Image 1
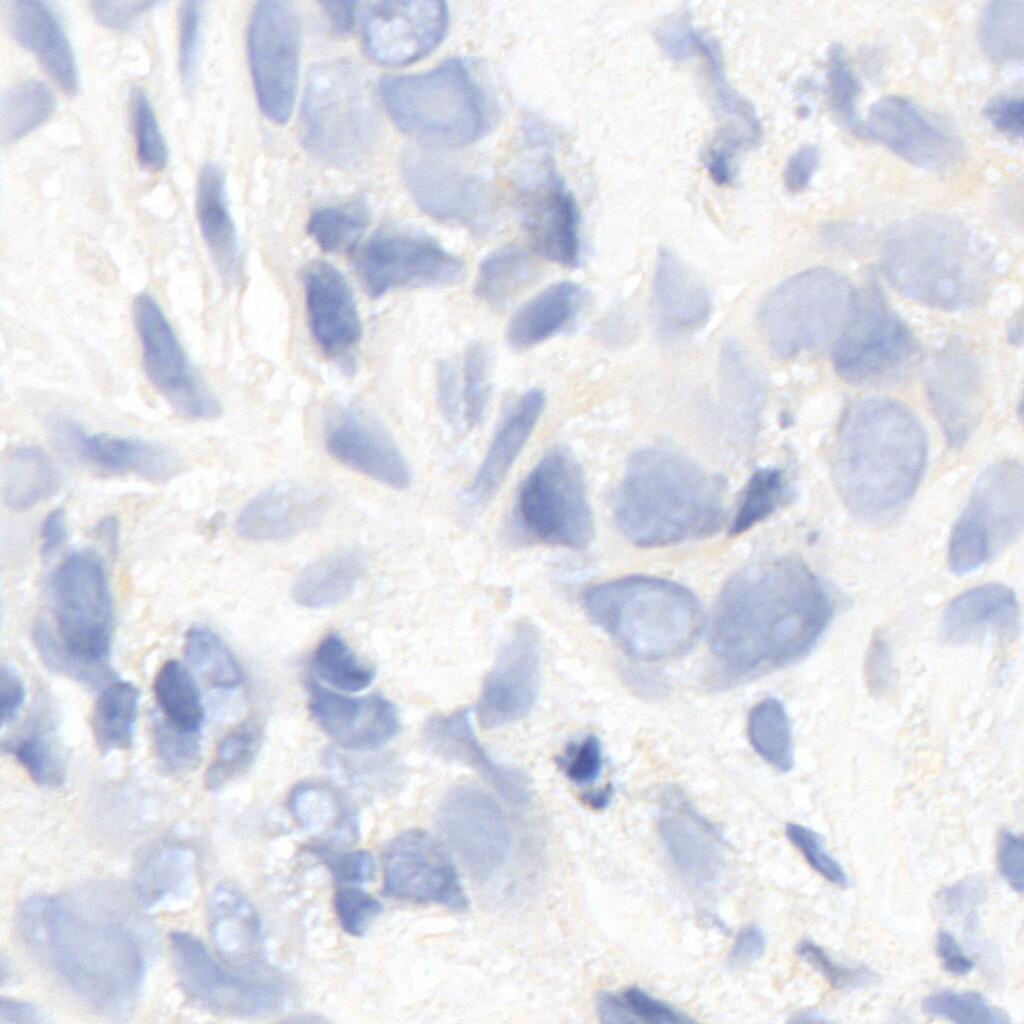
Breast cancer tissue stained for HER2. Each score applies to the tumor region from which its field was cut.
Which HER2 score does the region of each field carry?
The region scores 0, which is negative.
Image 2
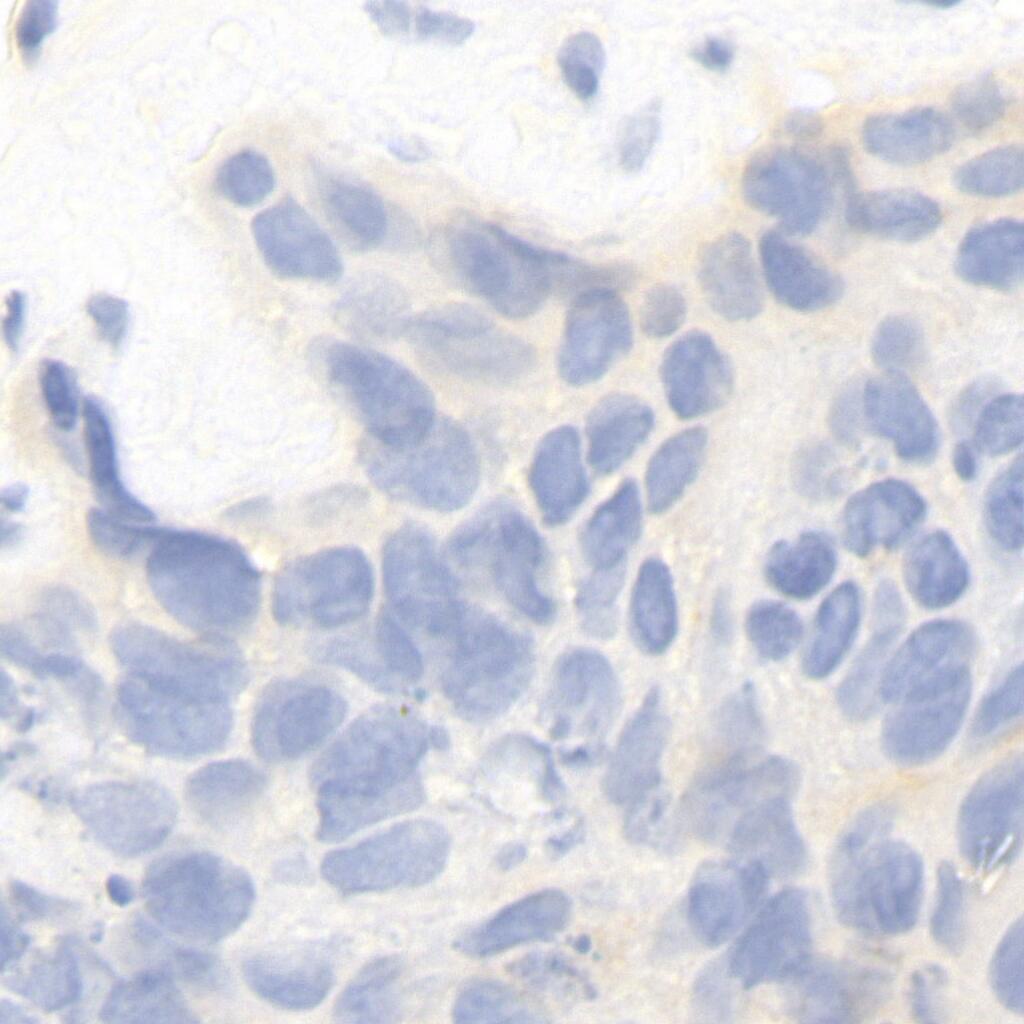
Region's HER2 IHC score: 0 (negative).
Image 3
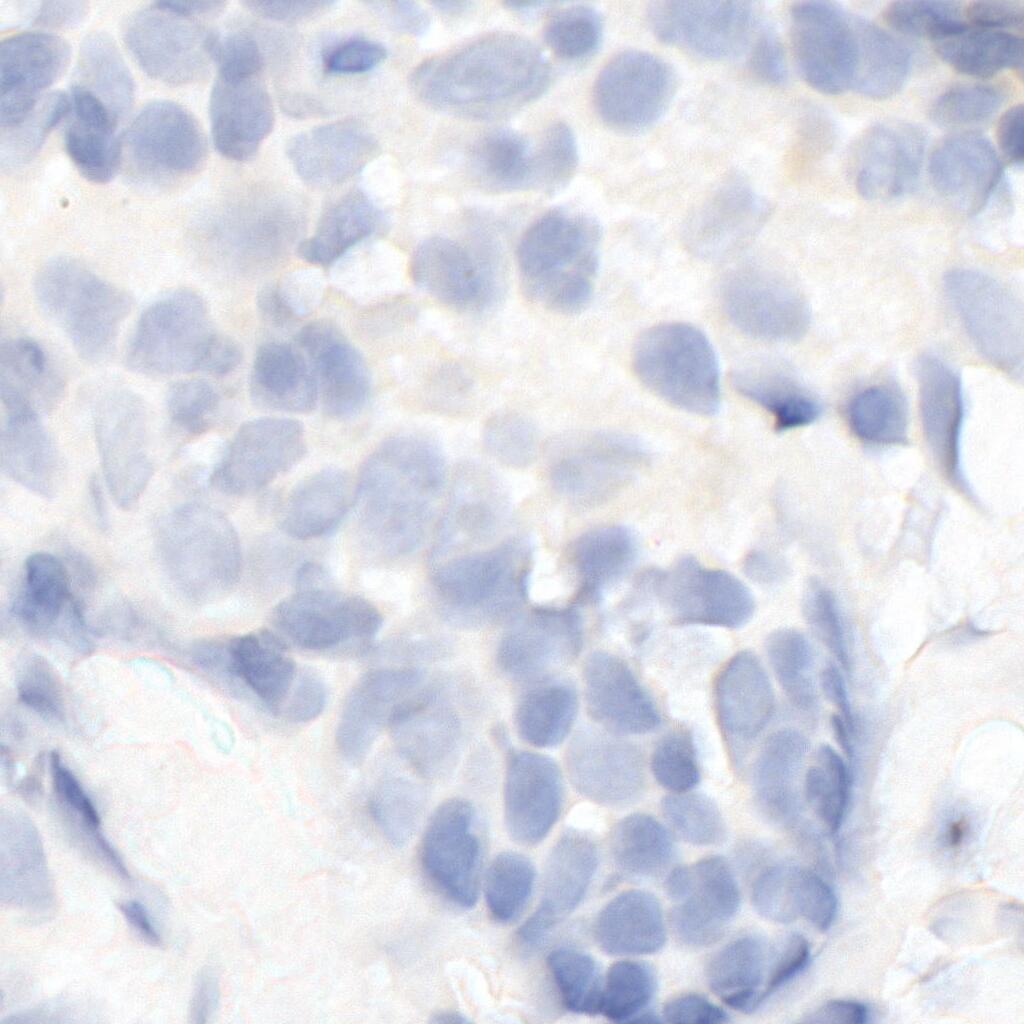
The region scores 0, which is negative.